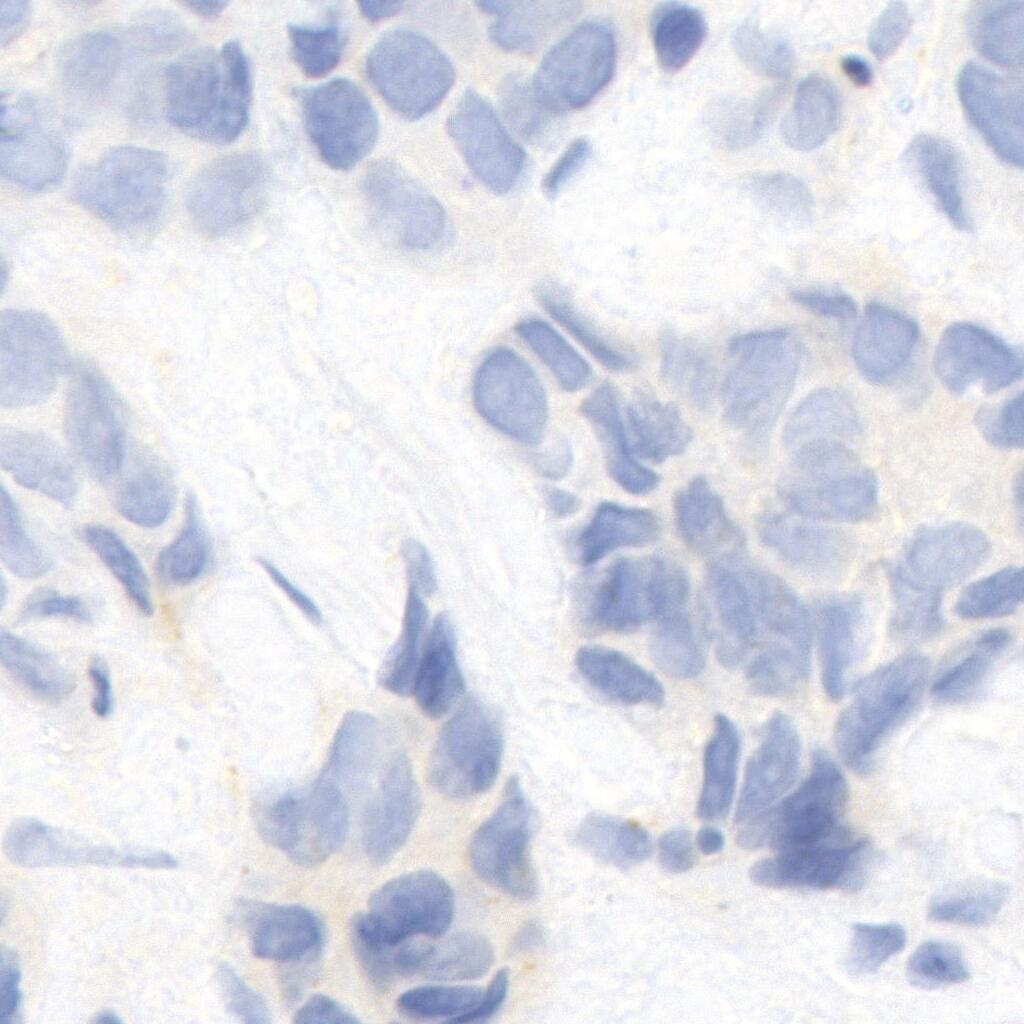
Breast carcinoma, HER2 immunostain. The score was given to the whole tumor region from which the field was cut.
IHC score of the tumor region: 0, negative. A patient's HER2 score is read over the whole tumor, not one field.